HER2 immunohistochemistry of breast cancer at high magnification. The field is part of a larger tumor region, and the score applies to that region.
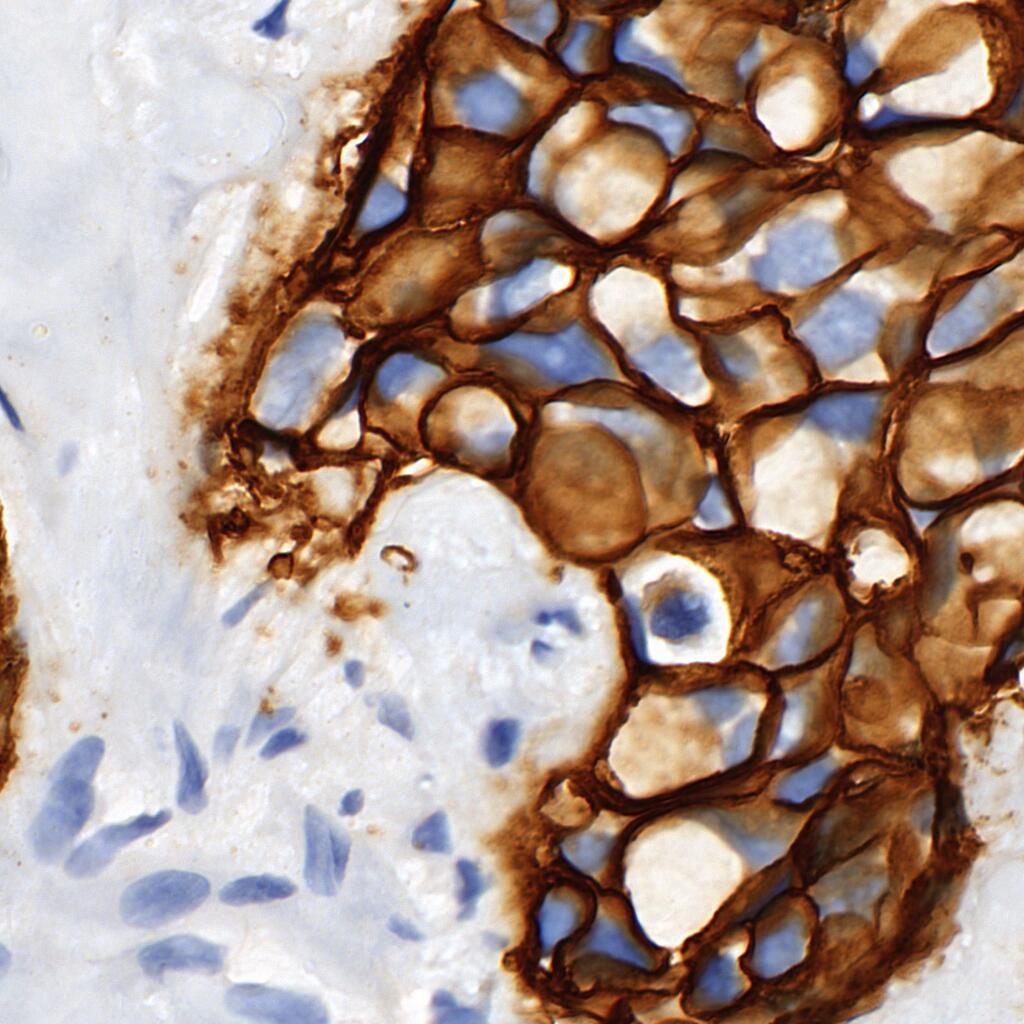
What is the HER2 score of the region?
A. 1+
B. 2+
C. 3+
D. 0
C. 3+